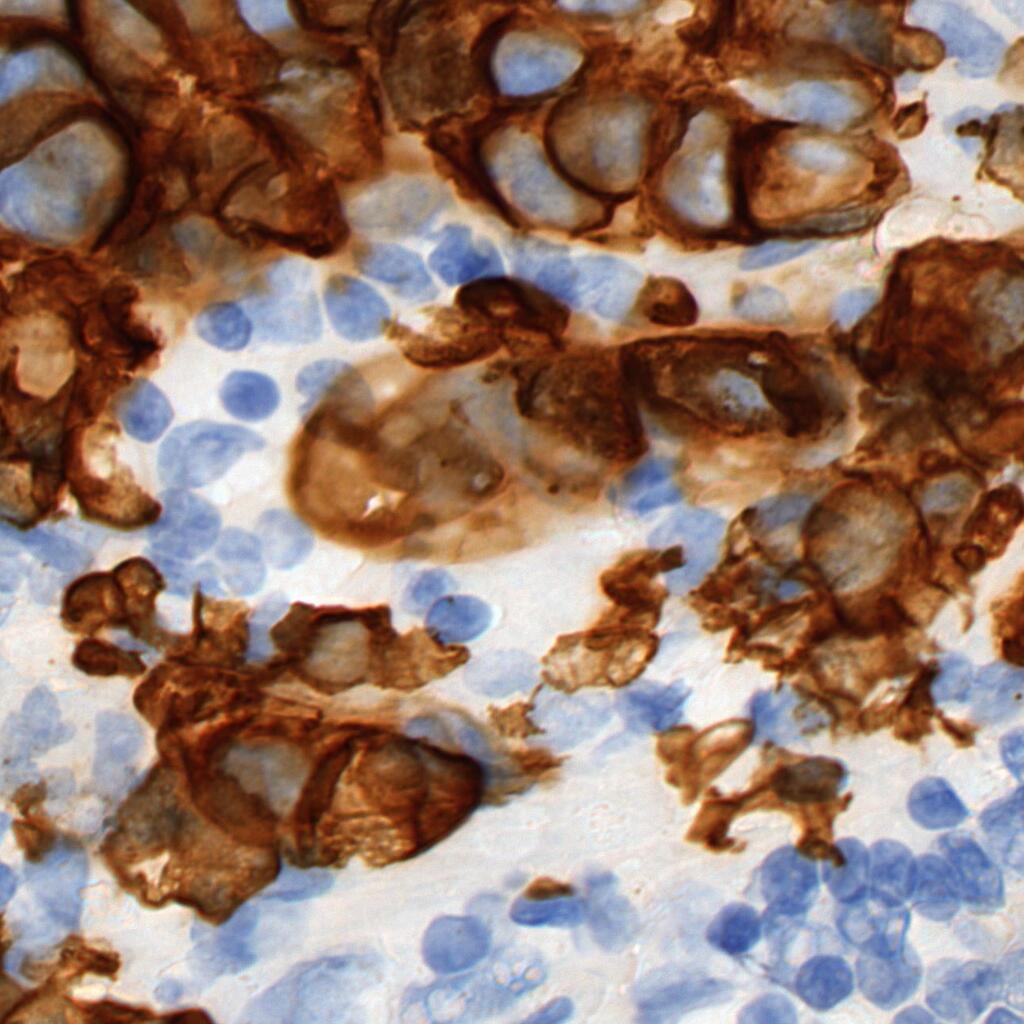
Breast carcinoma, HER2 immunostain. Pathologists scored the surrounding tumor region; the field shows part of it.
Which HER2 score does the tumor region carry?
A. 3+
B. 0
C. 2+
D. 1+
A. 3+